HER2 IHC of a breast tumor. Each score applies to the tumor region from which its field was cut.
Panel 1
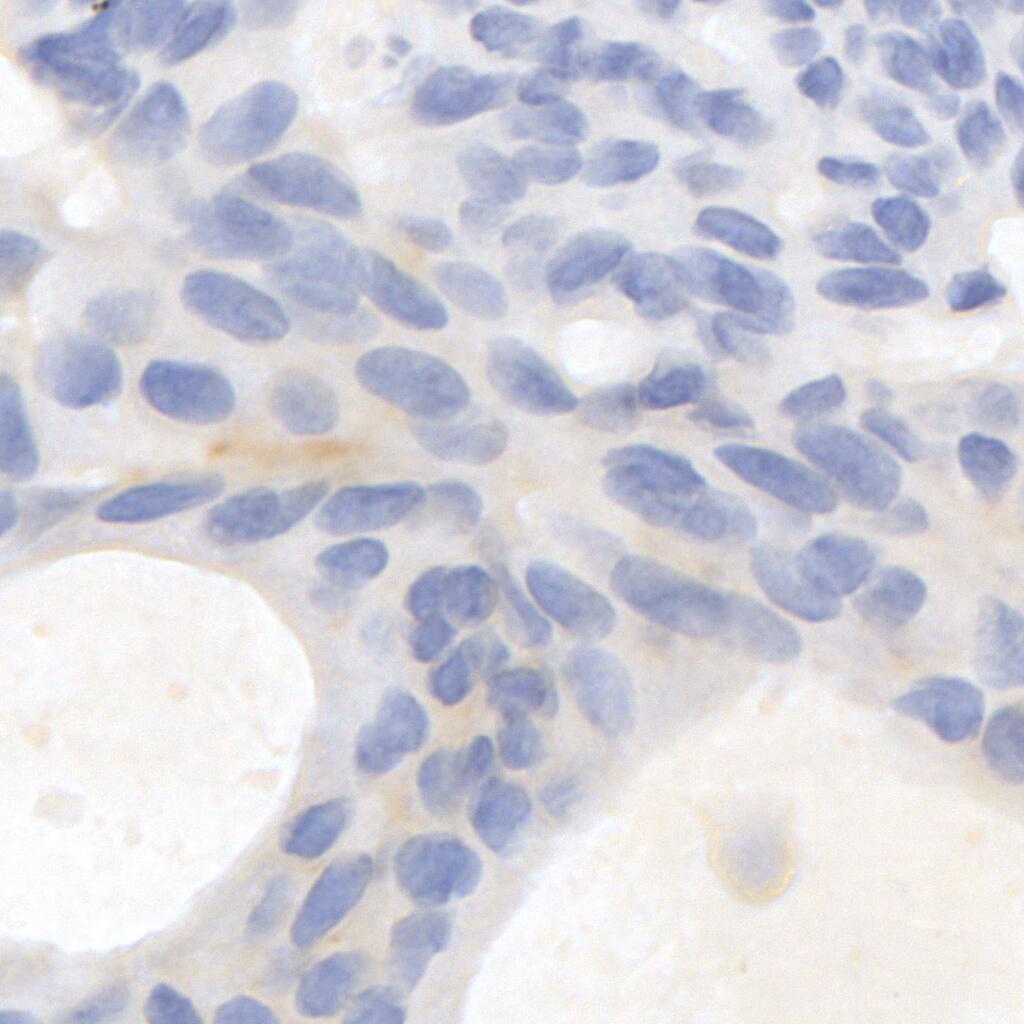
HER2 score of the region: 0, negative.
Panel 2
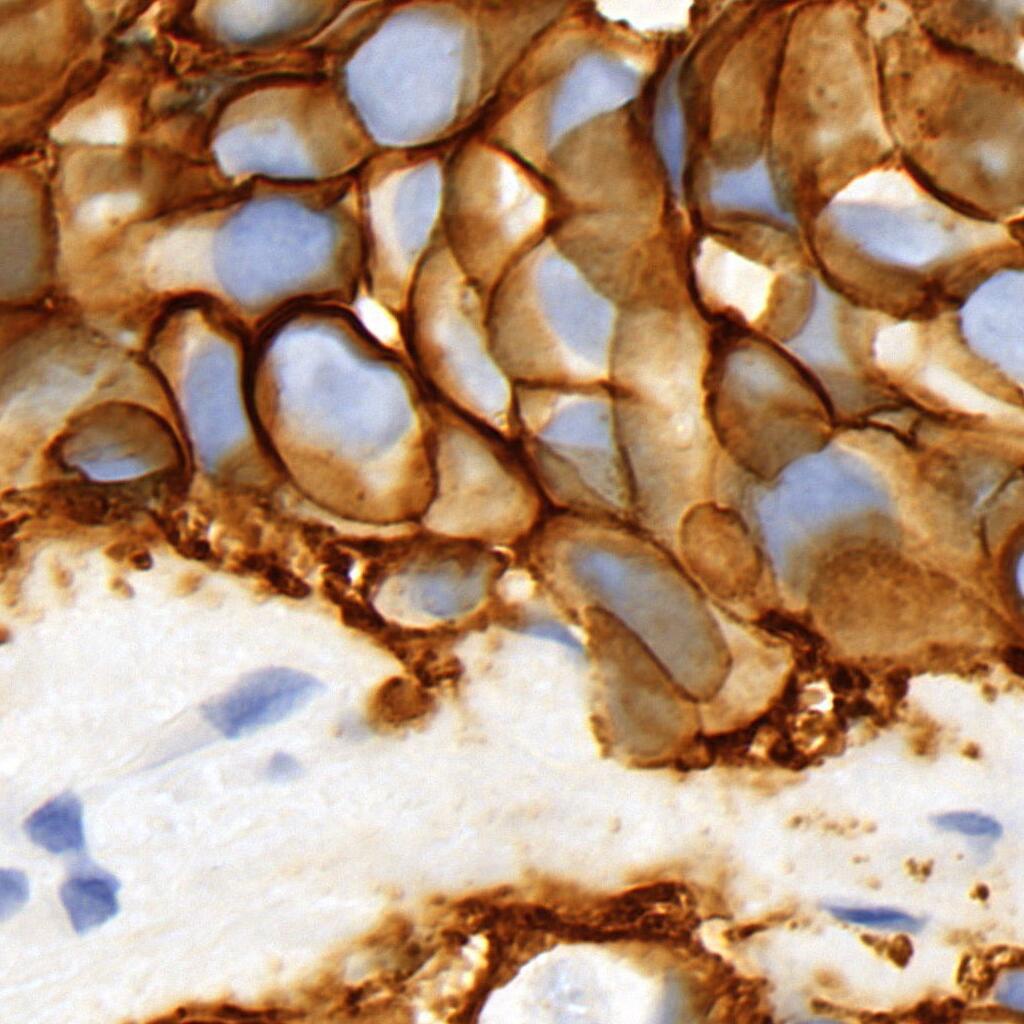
The region scores 3+, which is positive.
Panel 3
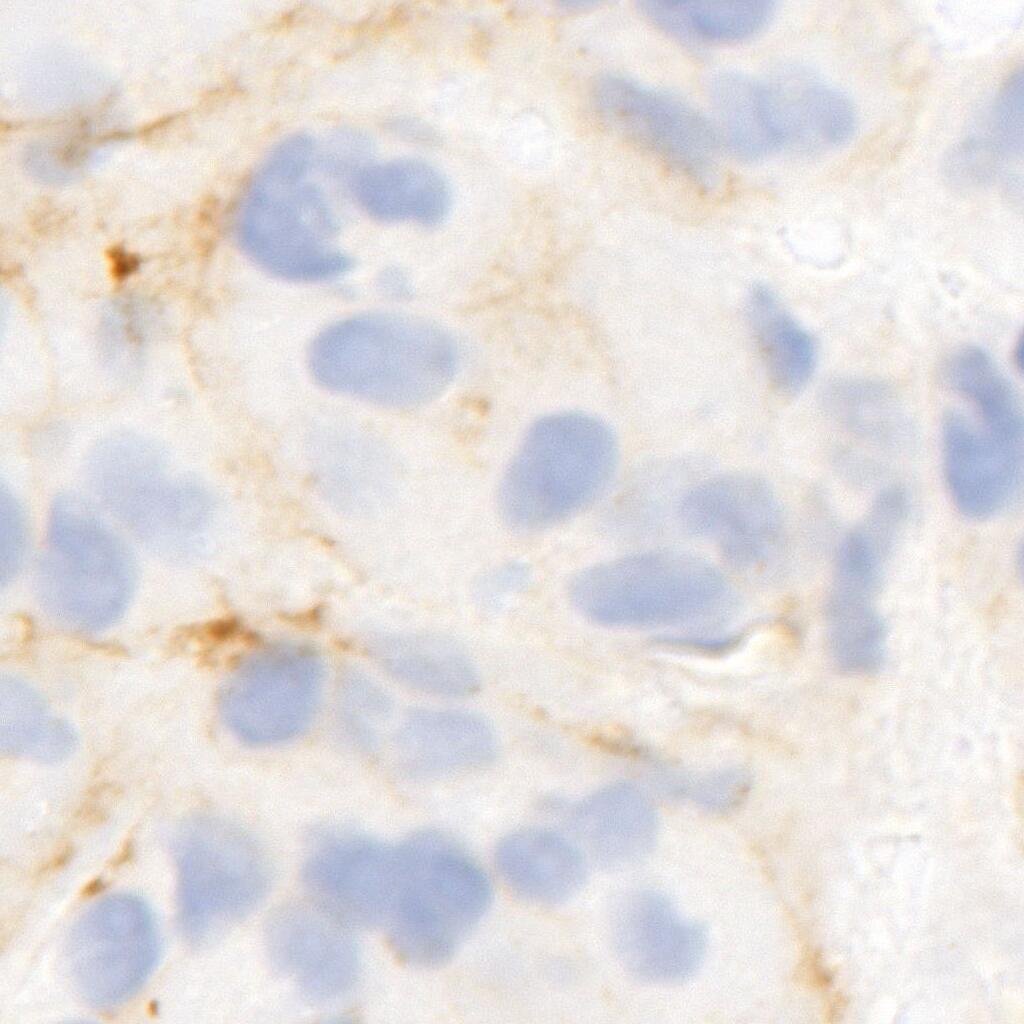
The region is negative for HER2 by immunohistochemistry (score 1+).